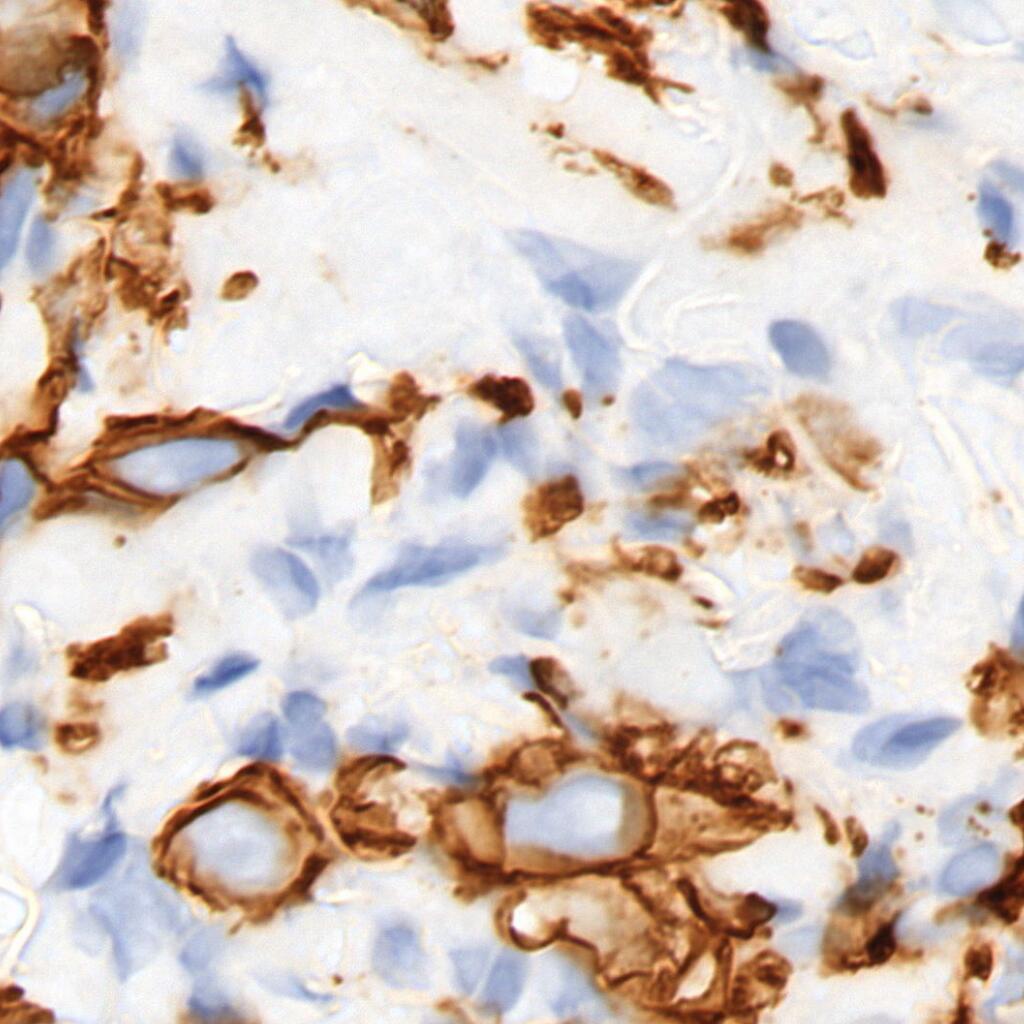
HER2 IHC of a breast tumor.
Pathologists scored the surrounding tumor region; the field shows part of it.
Region's HER2 IHC score: 3+, positive. This score means strong, complete circumferential membrane staining in more than 10% of tumor cells.